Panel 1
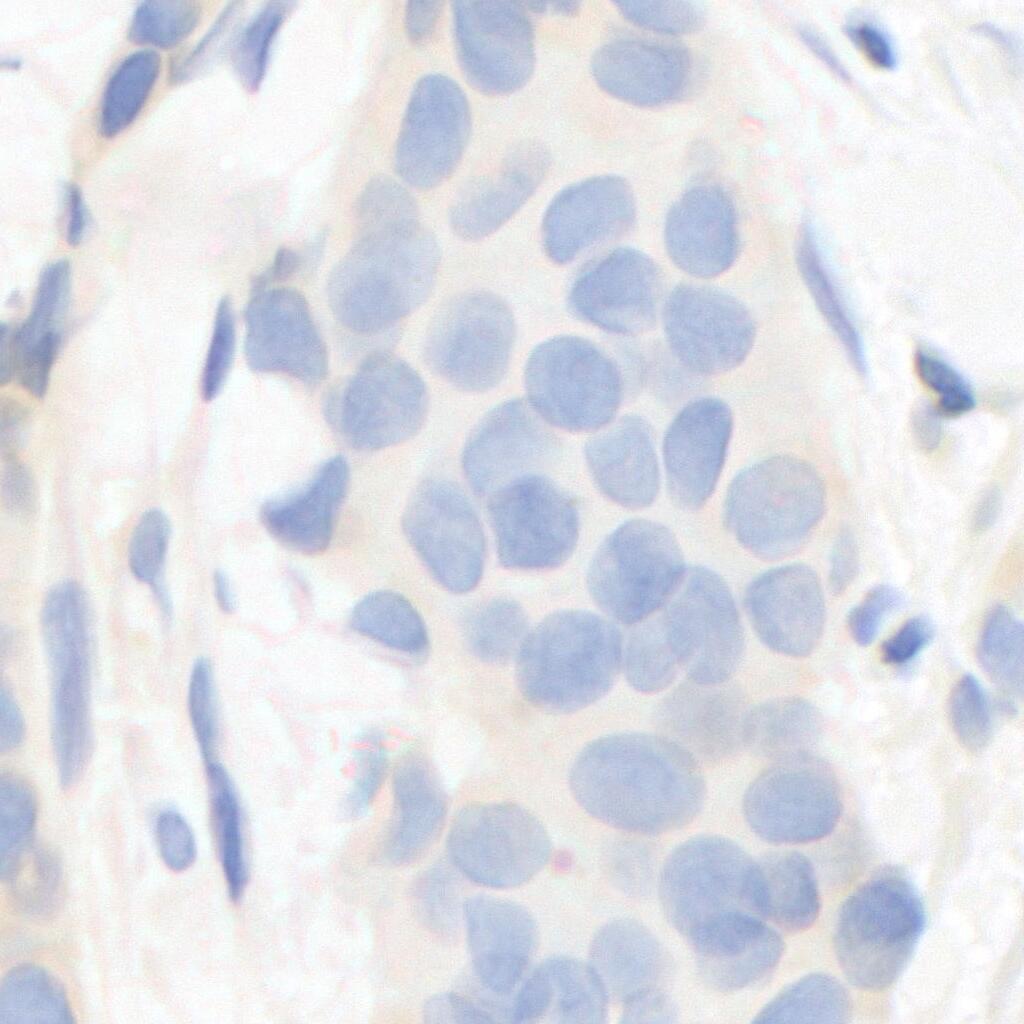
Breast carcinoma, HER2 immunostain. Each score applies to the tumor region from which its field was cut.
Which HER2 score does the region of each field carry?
The region scores 0, which is negative. A patient's HER2 score is read over the whole tumor, not one field.
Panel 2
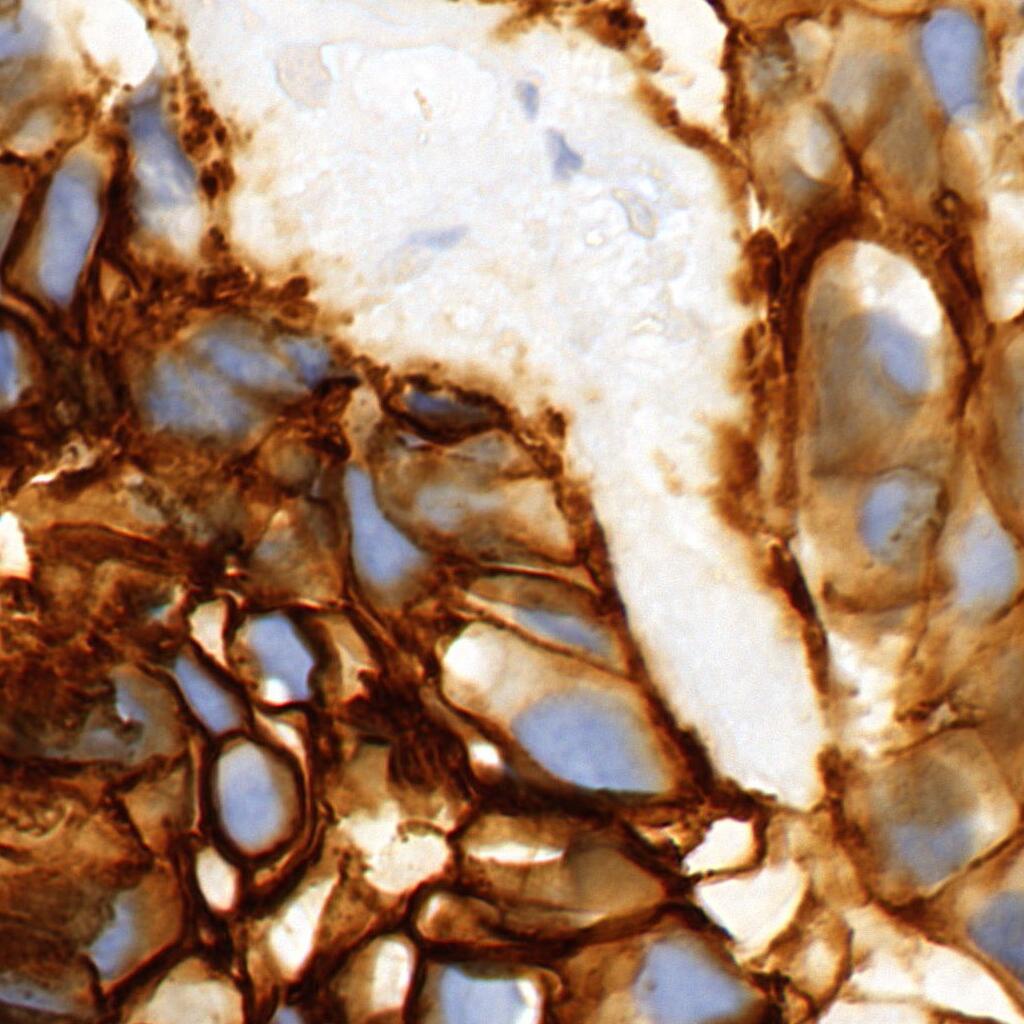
IHC score of the tumor region: 3+, positive.
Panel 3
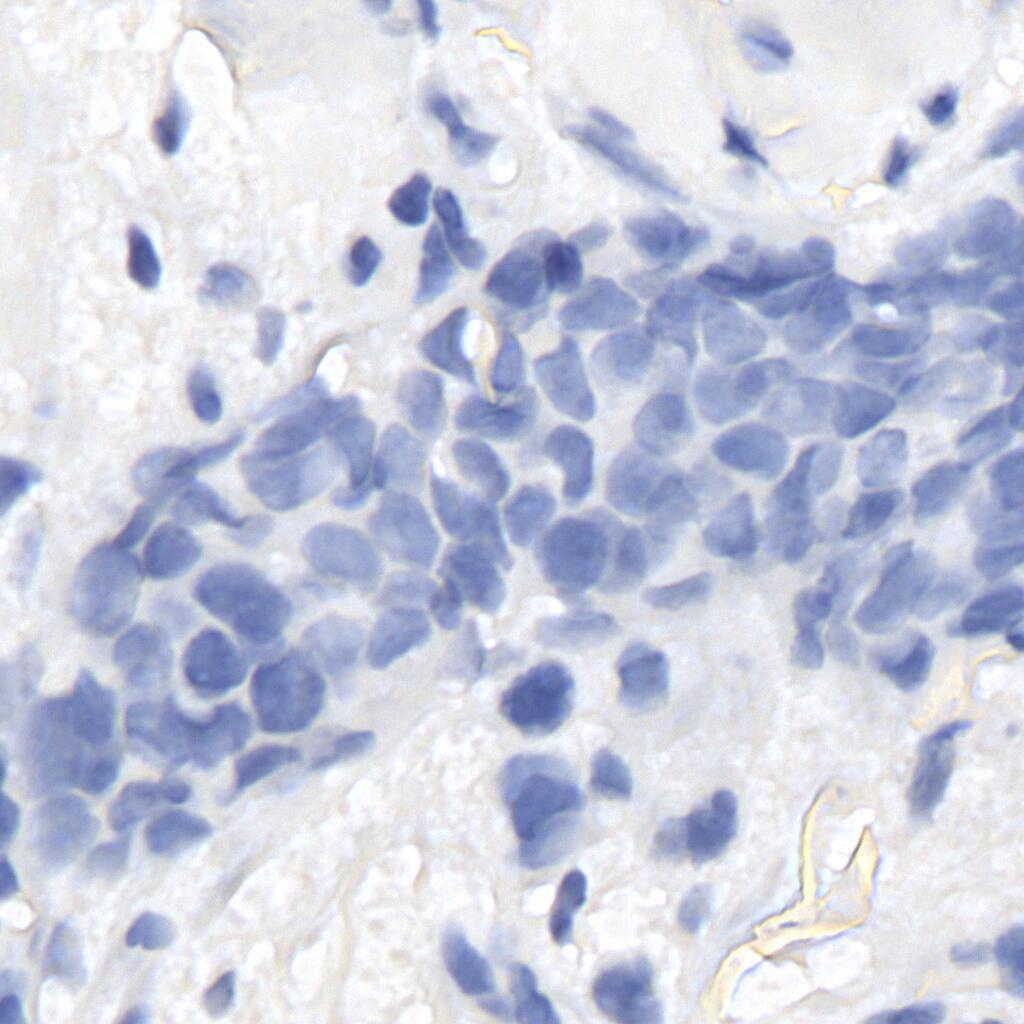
Region's HER2 IHC score: 0 (negative).